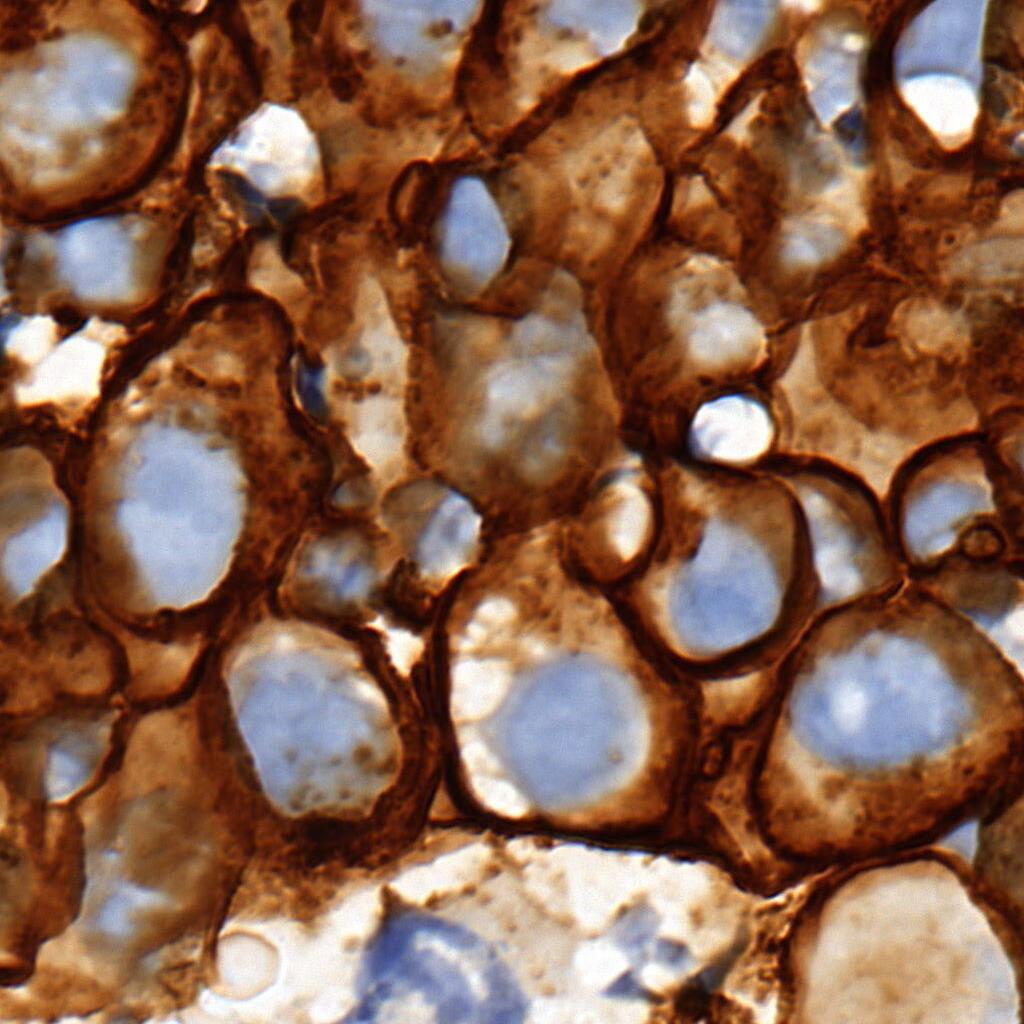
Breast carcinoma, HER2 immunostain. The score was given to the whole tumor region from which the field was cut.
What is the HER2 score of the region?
The region scores 3+, a score defined as intense, complete circumferential membrane staining in over 10% of tumor cells. The result is positive.